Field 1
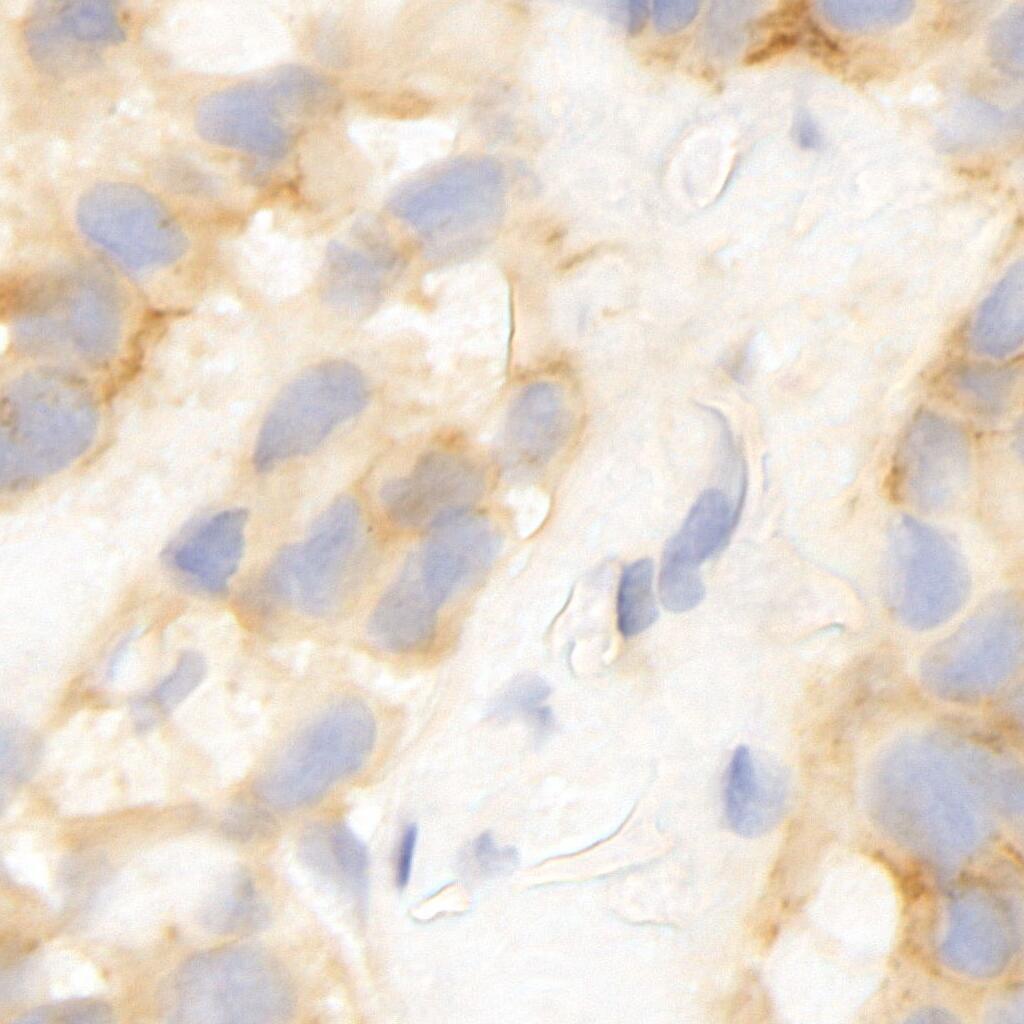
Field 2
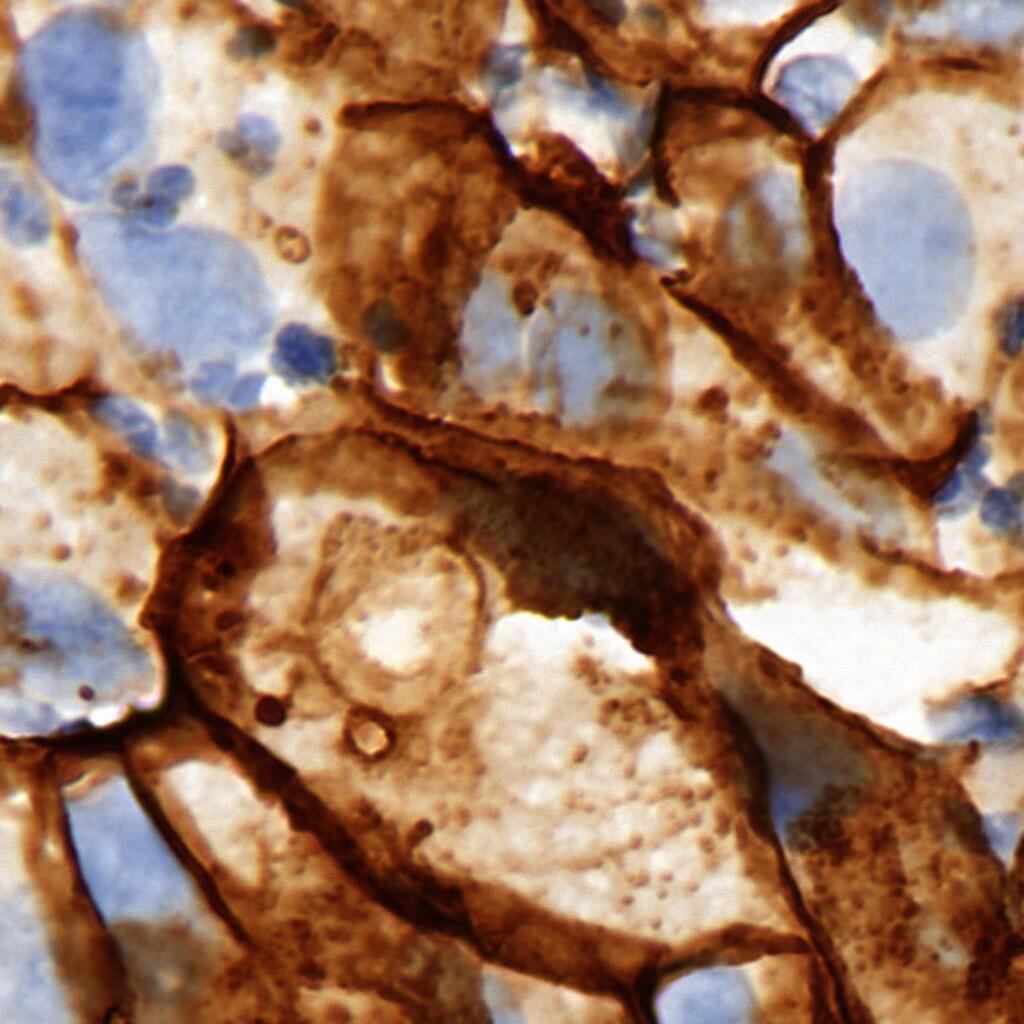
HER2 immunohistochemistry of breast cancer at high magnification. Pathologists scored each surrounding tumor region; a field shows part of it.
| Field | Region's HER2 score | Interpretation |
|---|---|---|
| 1 | 1+ | negative |
| 2 | 3+ | positive |